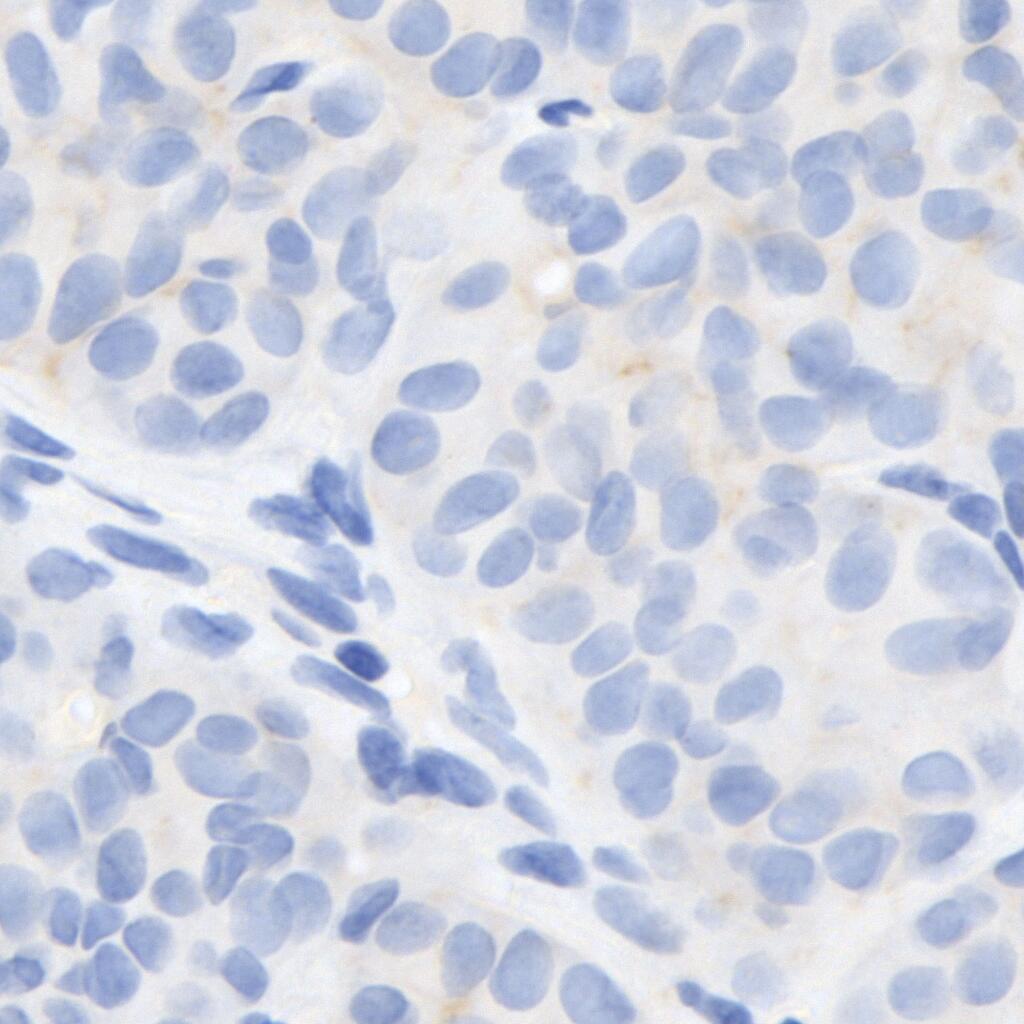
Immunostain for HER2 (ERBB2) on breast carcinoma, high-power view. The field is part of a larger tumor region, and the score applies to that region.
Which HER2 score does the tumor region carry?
The region scores 0, which is negative.